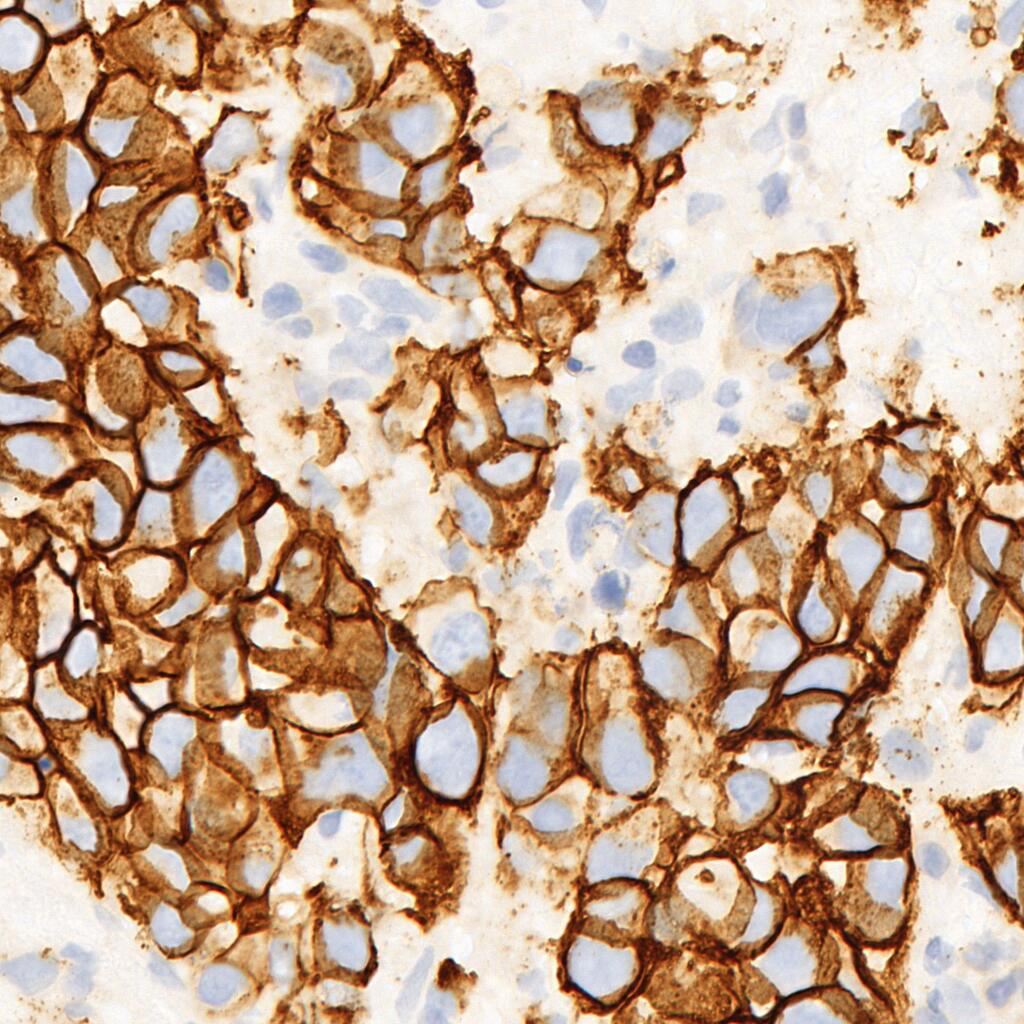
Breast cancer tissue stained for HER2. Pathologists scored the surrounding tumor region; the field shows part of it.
{"region_her2_score": "3+", "interpretation": "positive"}